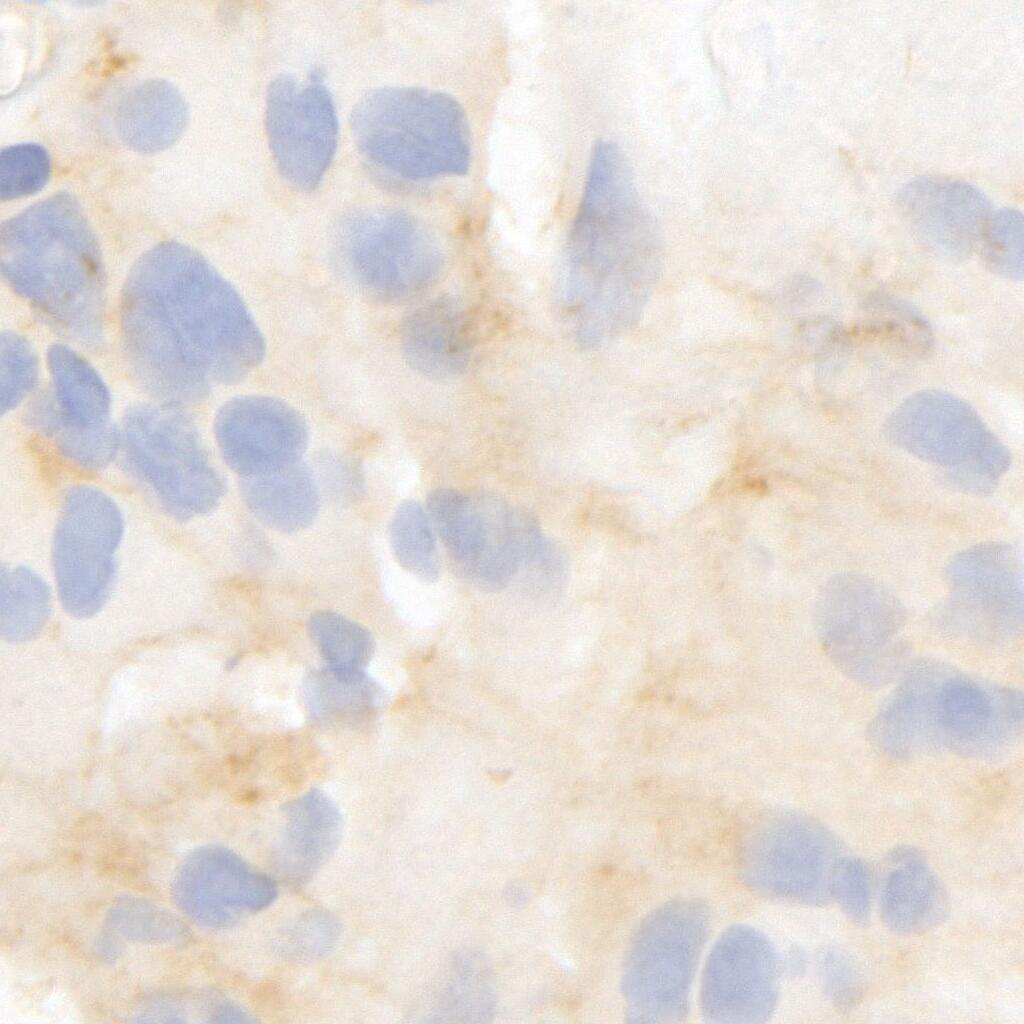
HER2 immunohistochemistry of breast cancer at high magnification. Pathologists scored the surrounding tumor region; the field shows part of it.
HER2 score of the region: 1+
Interpretation: negative